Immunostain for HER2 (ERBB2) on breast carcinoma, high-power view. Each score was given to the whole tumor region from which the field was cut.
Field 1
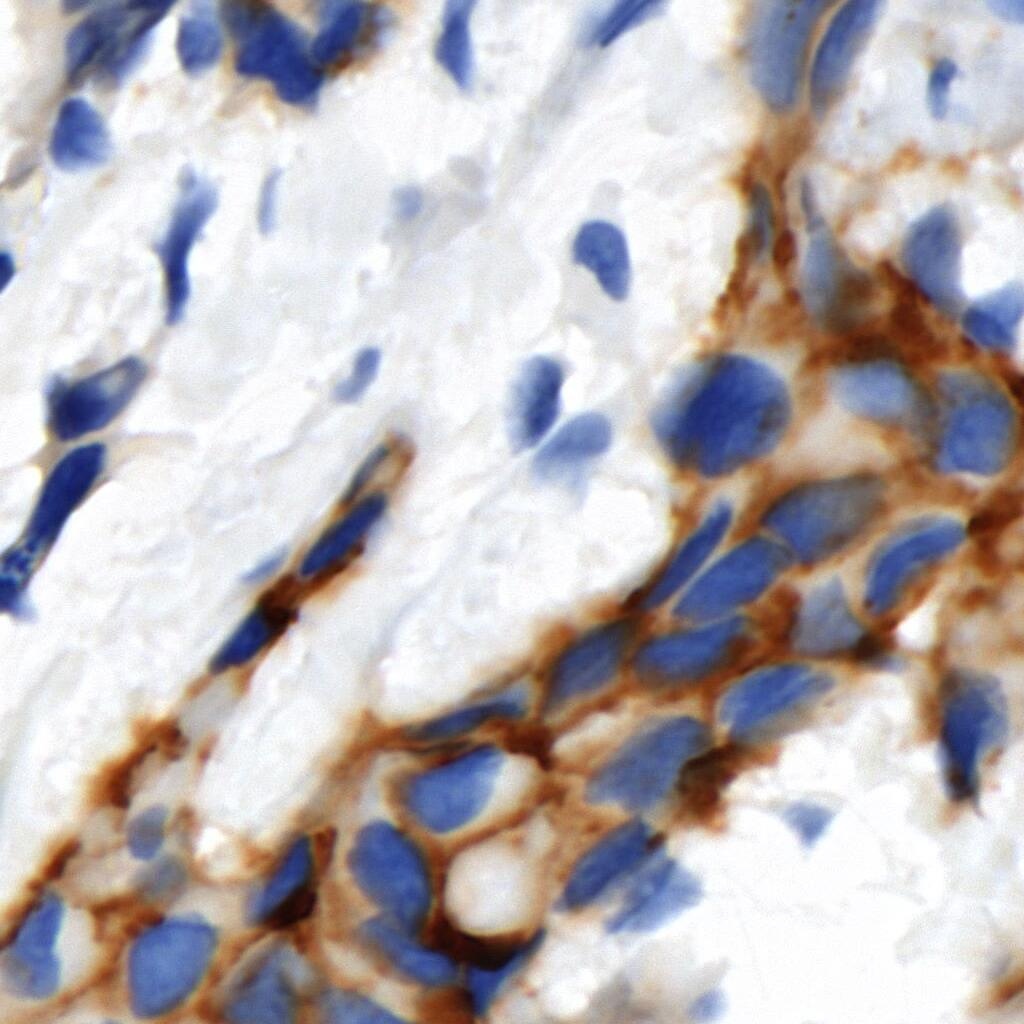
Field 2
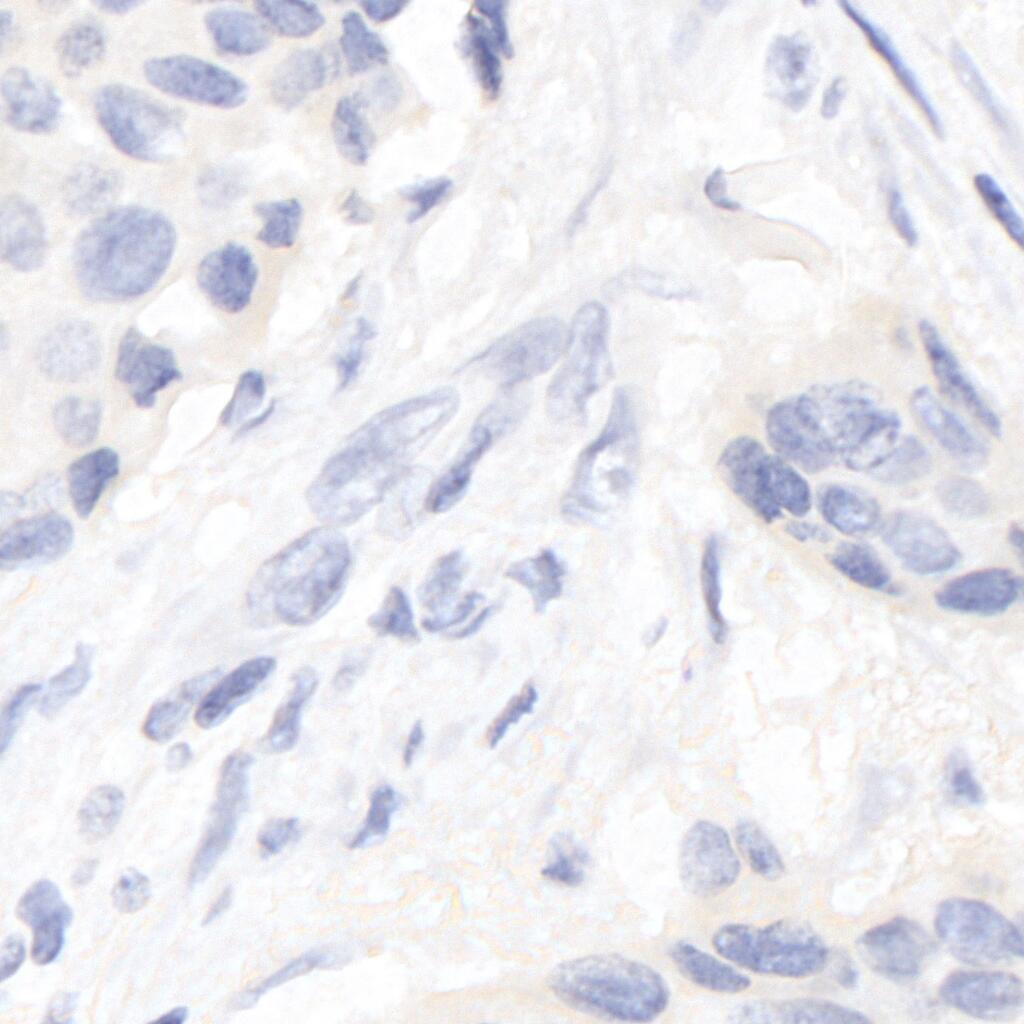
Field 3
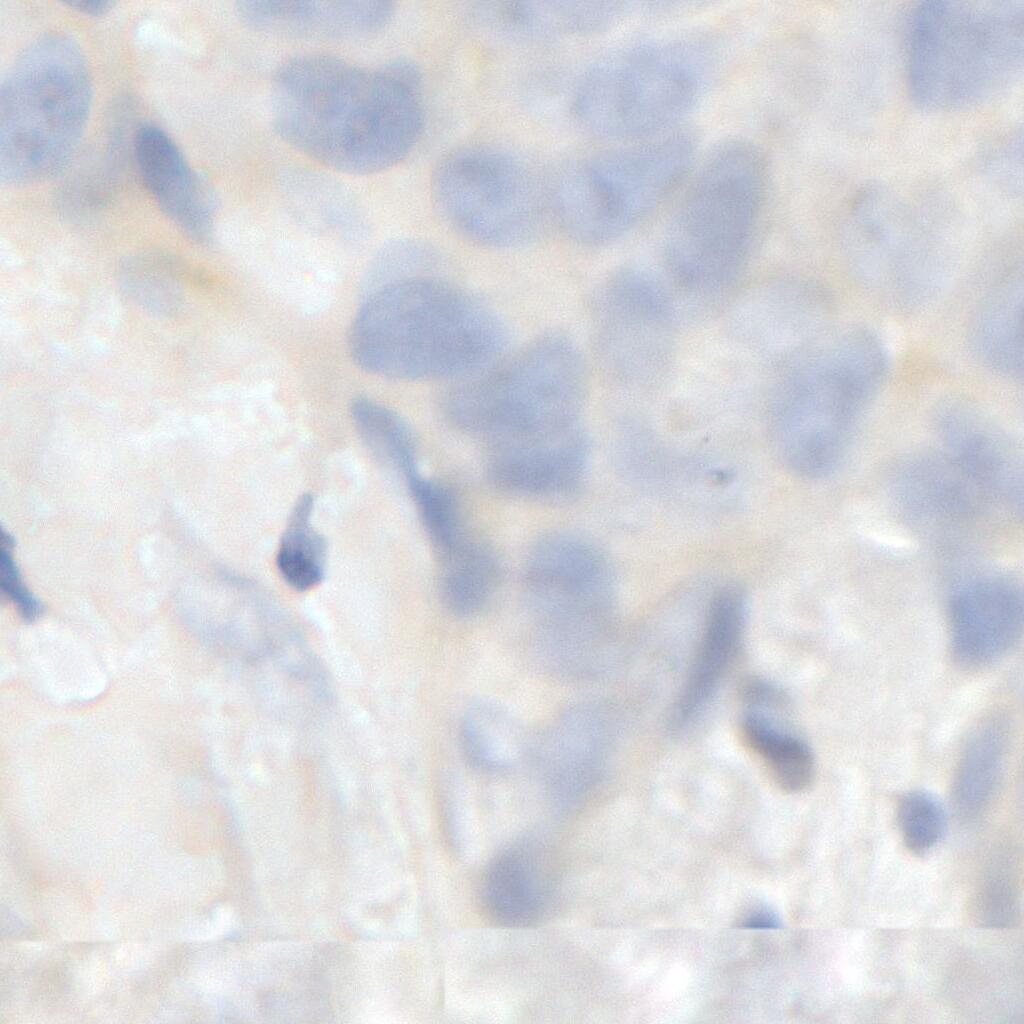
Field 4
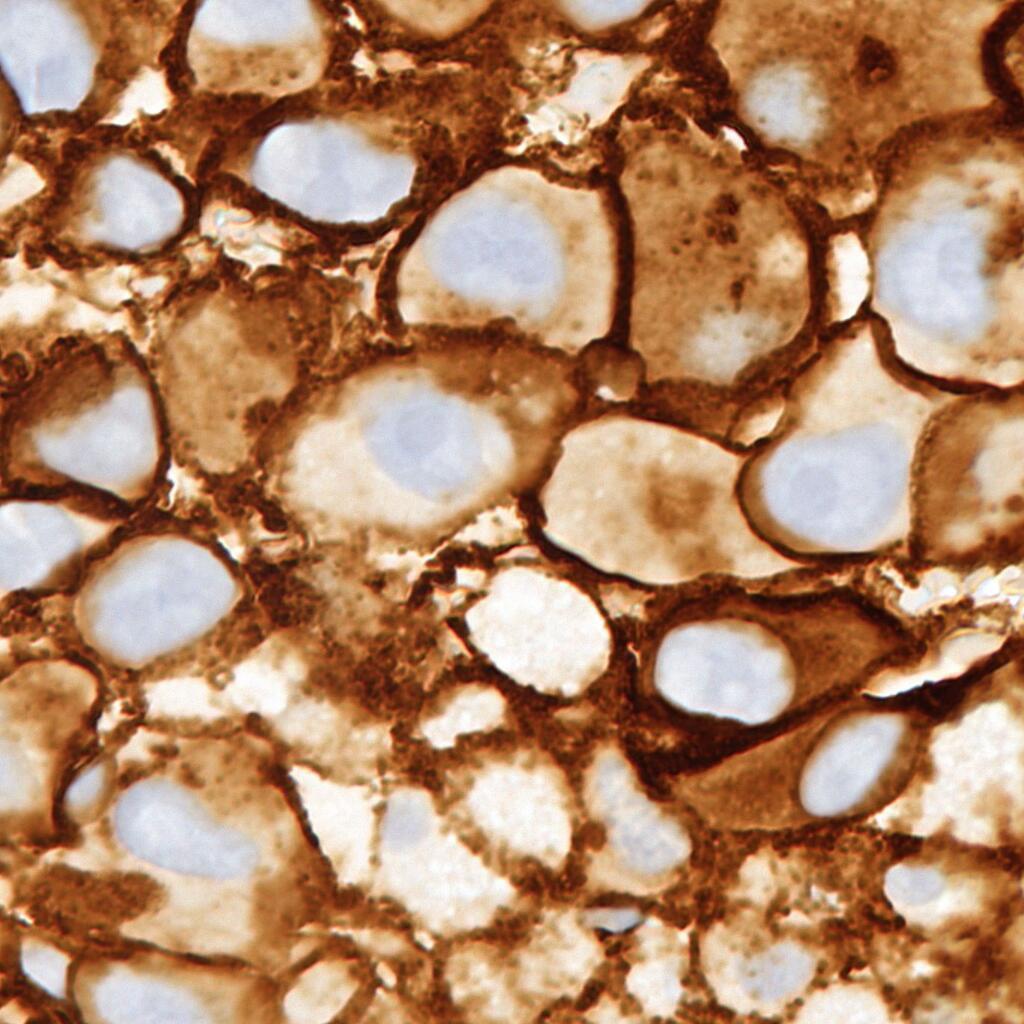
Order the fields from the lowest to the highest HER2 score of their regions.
Field 2 (0), Field 3 (1+), Field 1 (2+), Field 4 (3+).
Field 1: equivocal.
Field 2: negative.
Field 3: negative.
Field 4: positive.